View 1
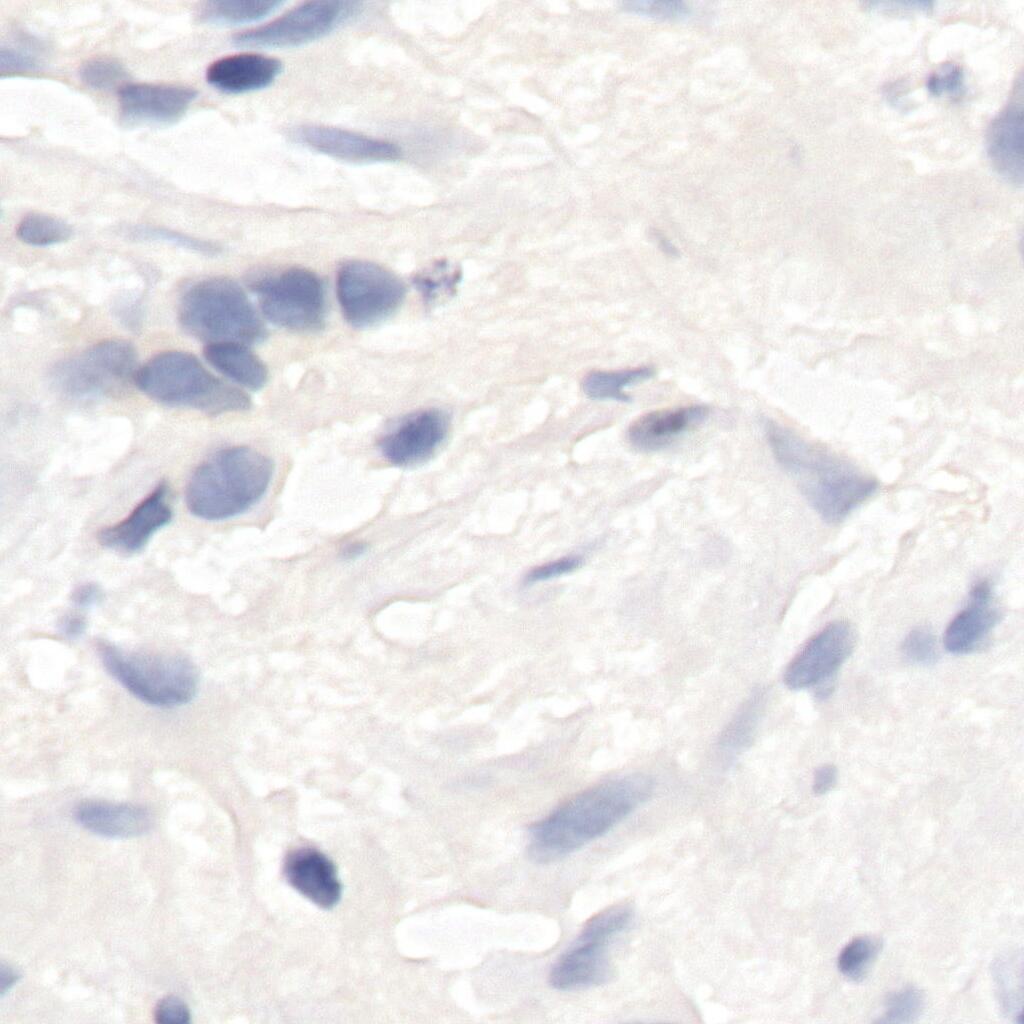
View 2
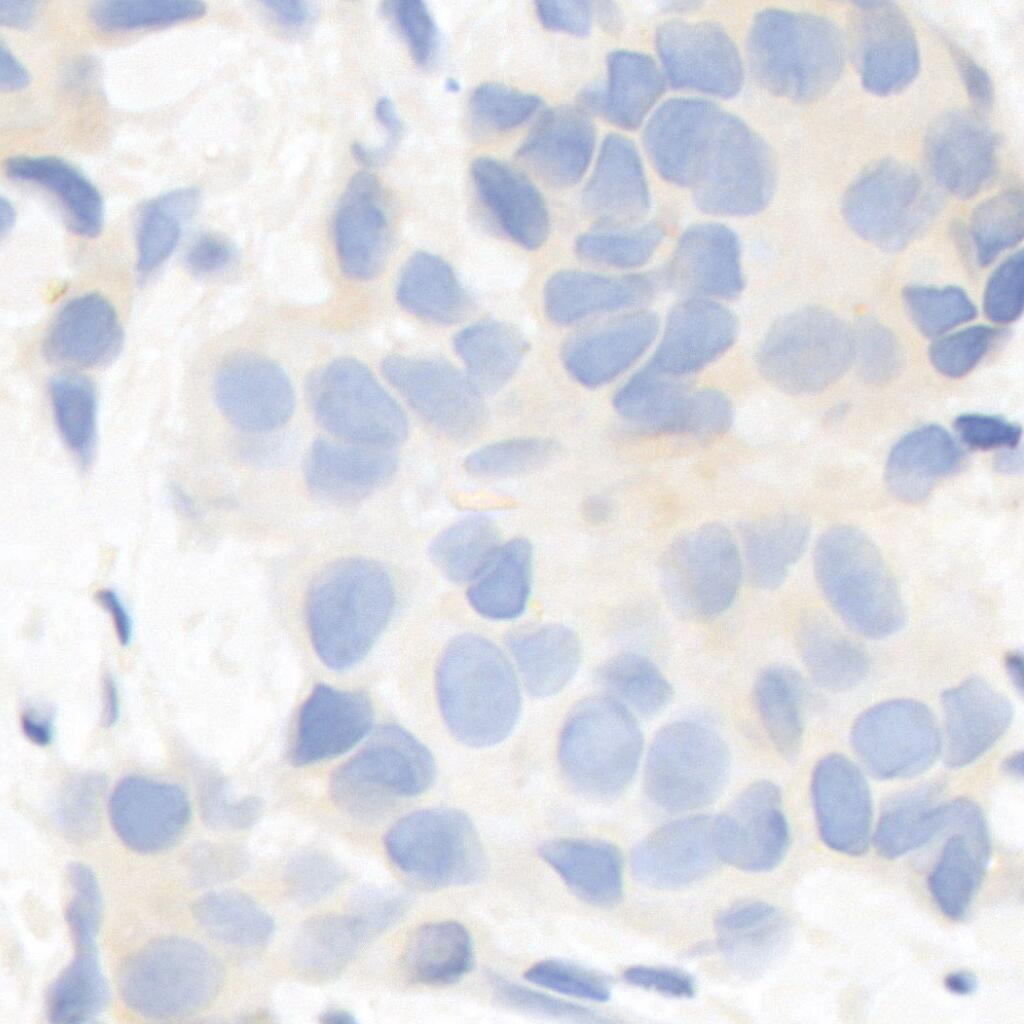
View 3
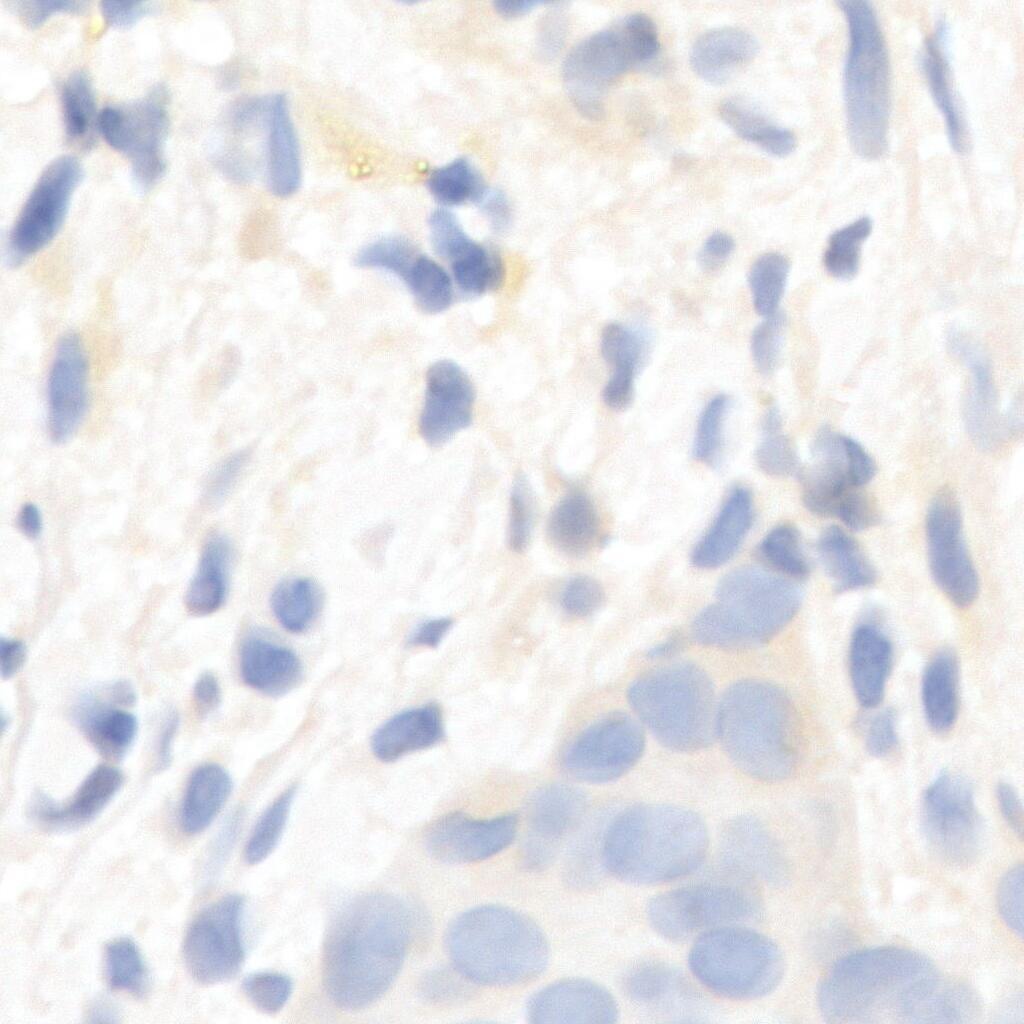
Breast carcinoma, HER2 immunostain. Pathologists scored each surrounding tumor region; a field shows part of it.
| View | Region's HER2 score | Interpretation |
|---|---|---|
| 1 | 0 | negative |
| 2 | 0 | negative |
| 3 | 0 | negative |